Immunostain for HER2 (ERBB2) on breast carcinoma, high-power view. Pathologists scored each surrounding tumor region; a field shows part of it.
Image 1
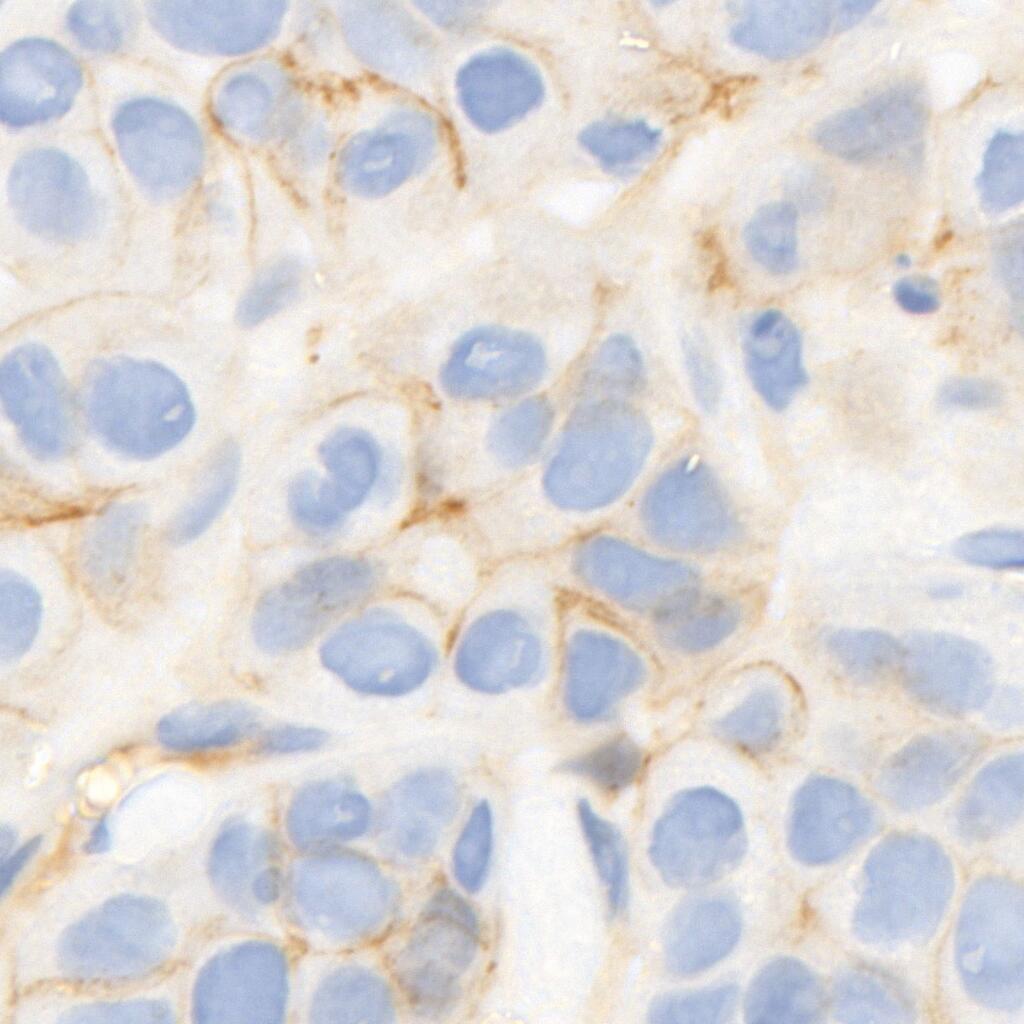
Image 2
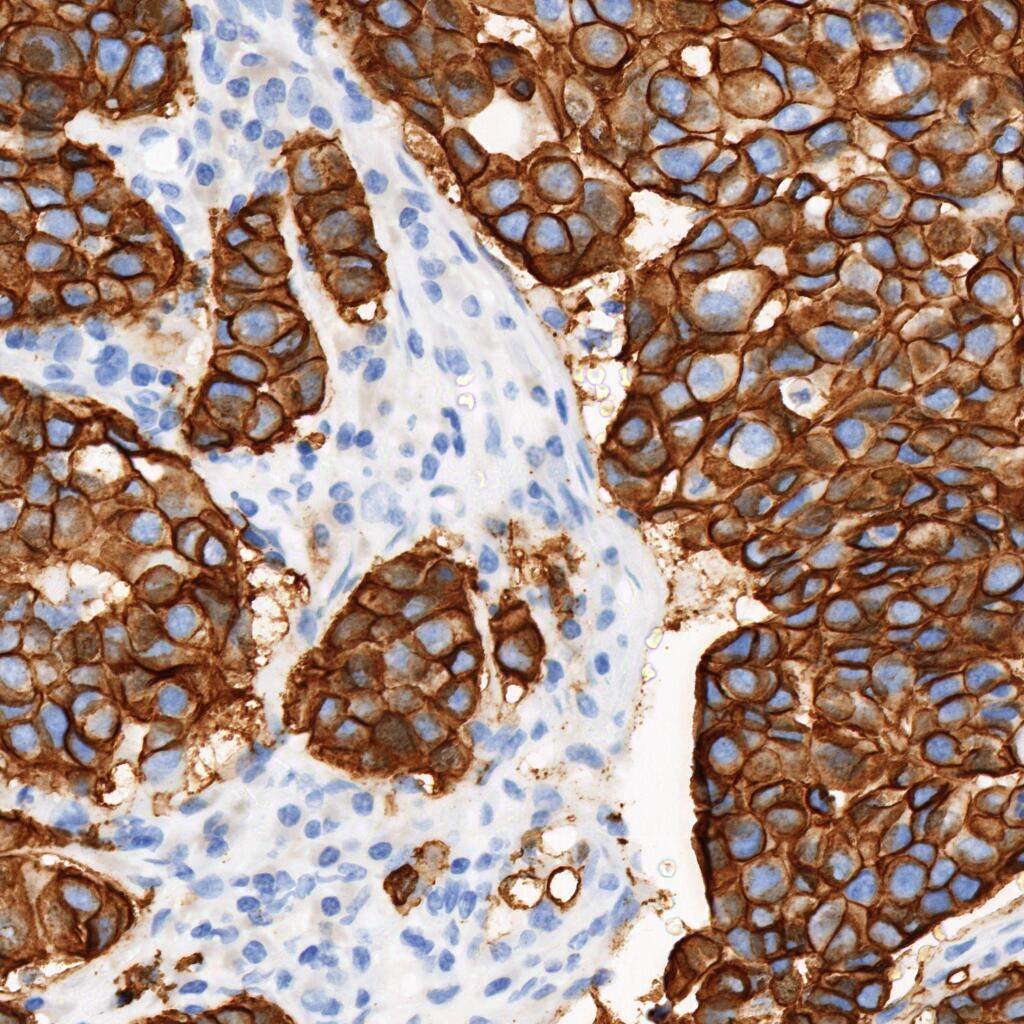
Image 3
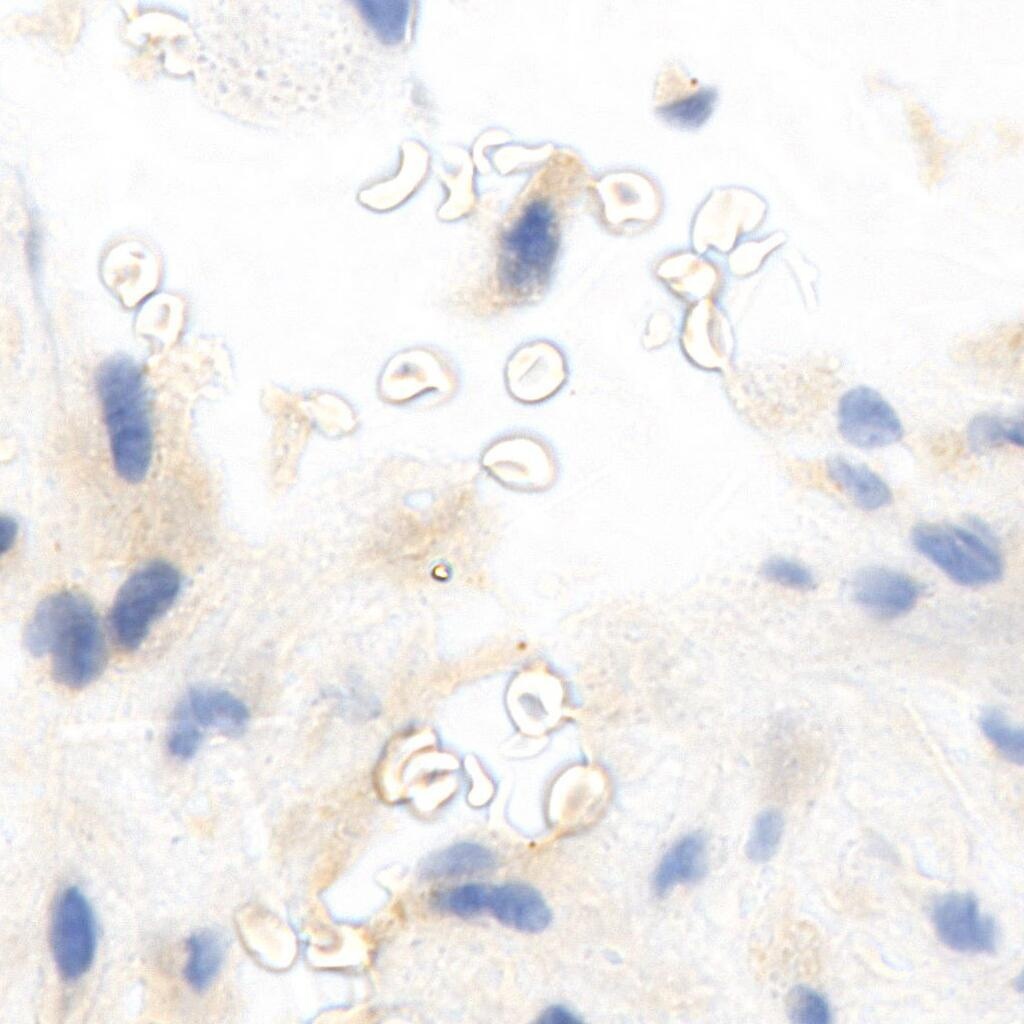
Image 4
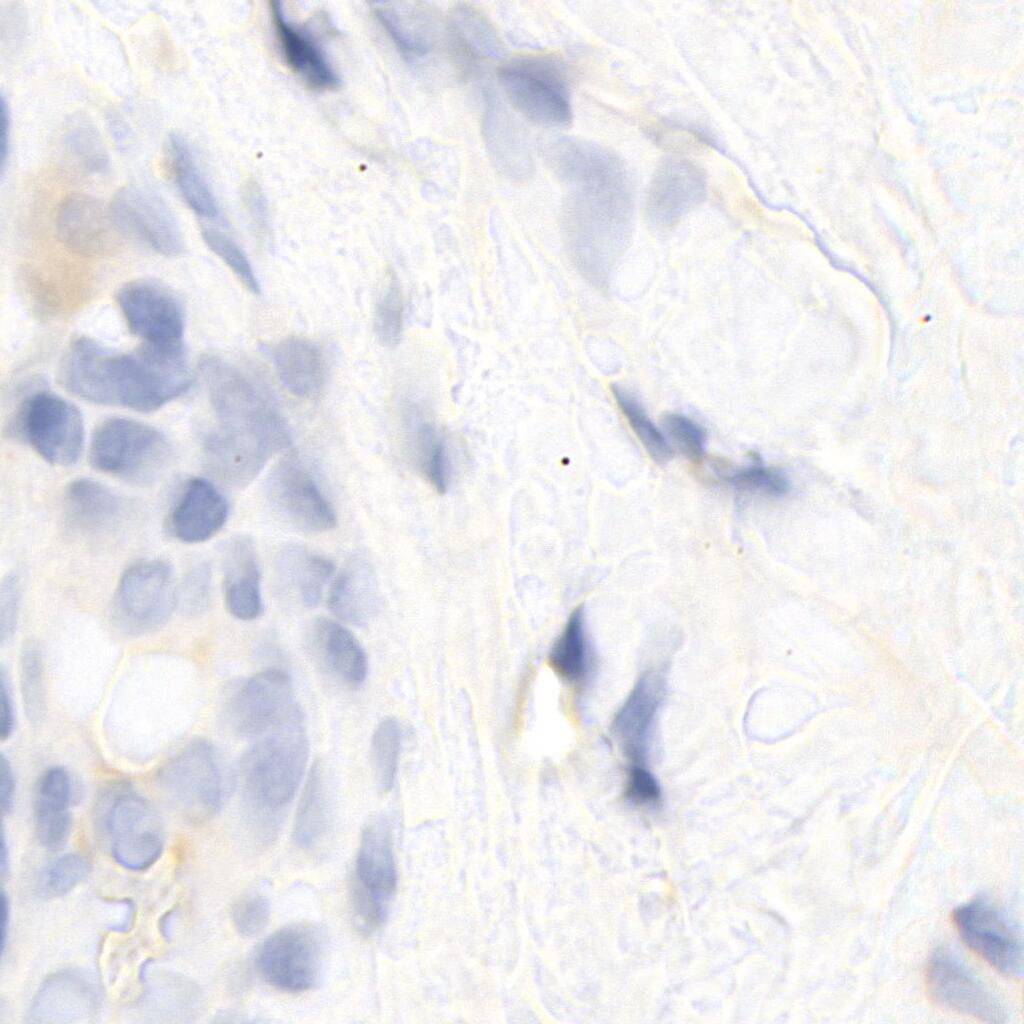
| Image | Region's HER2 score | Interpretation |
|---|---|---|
| 1 | 1+ | negative |
| 2 | 3+ | positive |
| 3 | 0 | negative |
| 4 | 0 | negative |